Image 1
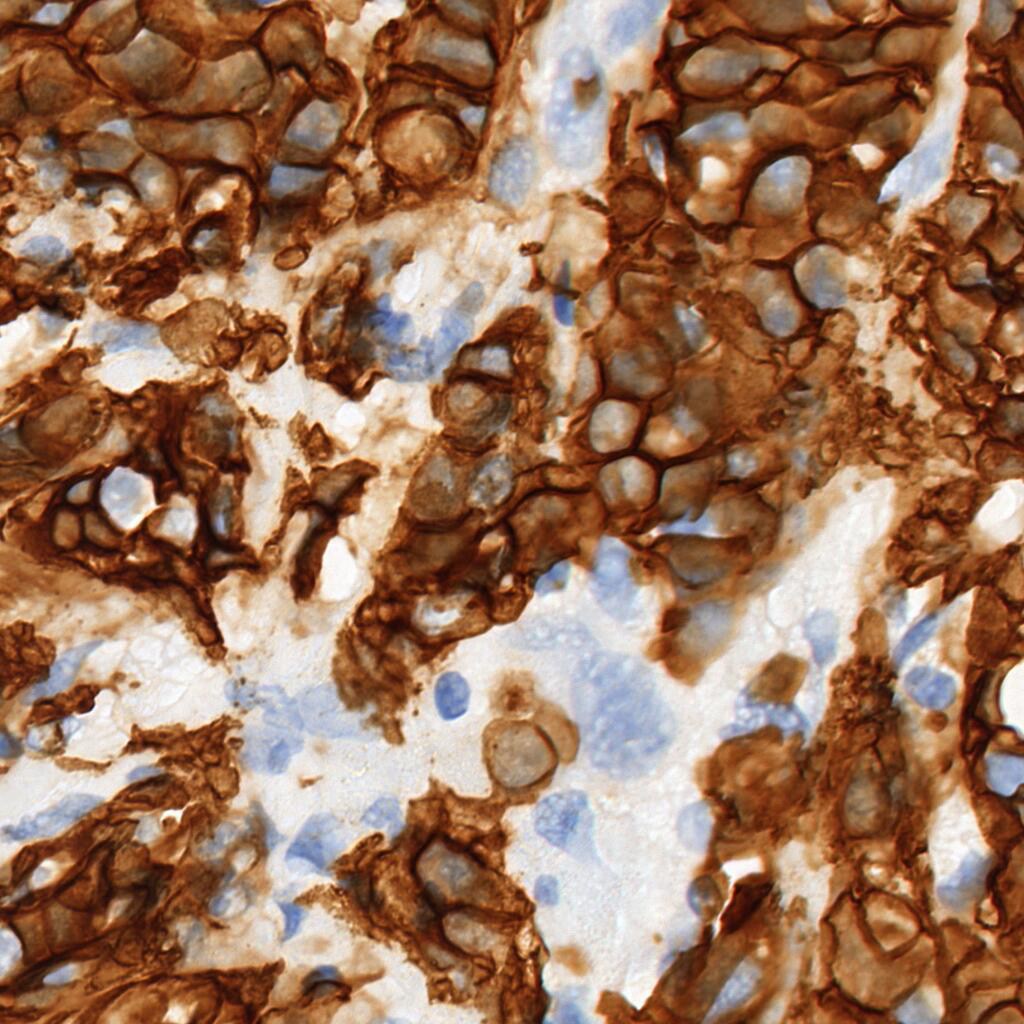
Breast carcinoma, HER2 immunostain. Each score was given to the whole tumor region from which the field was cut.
{"region_her2_score": "3+", "interpretation": "positive"}
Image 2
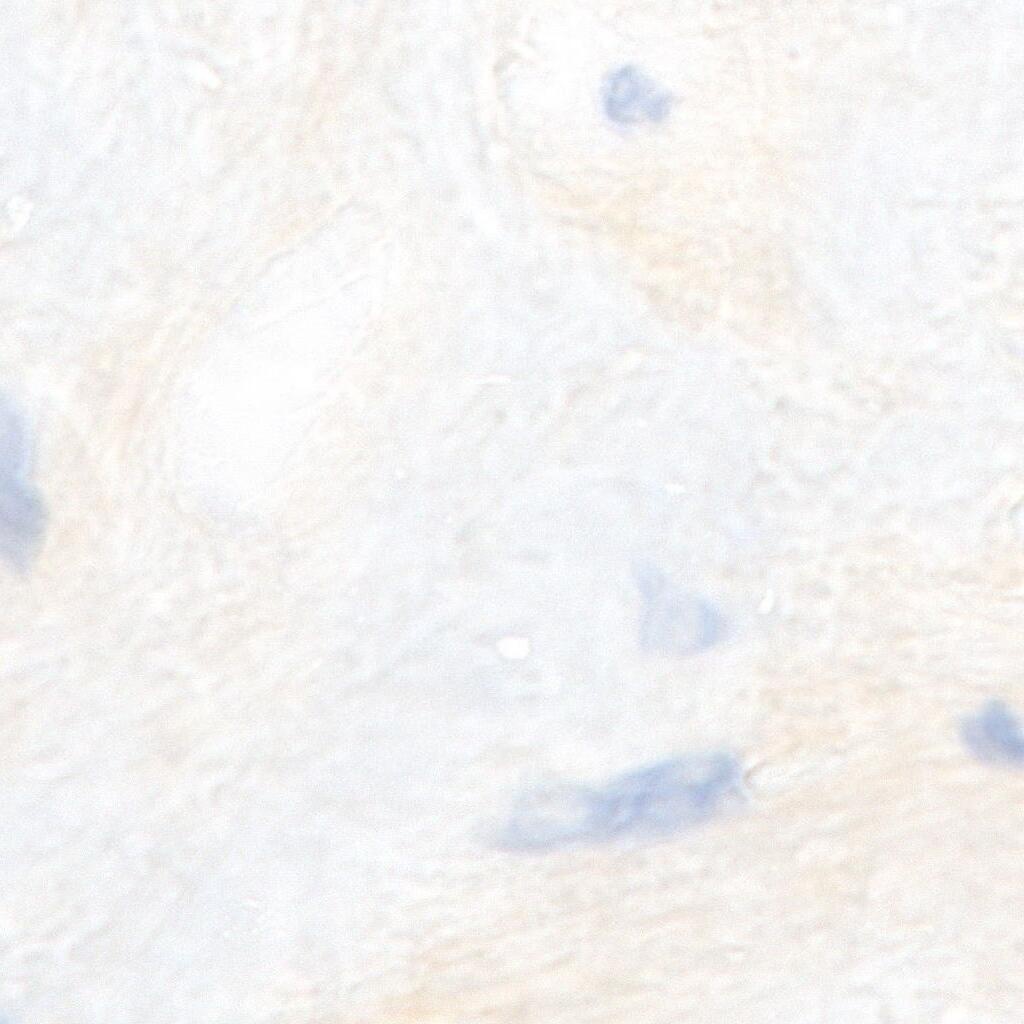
{"region_her2_ihc_score": "0", "interpretation": "negative"}